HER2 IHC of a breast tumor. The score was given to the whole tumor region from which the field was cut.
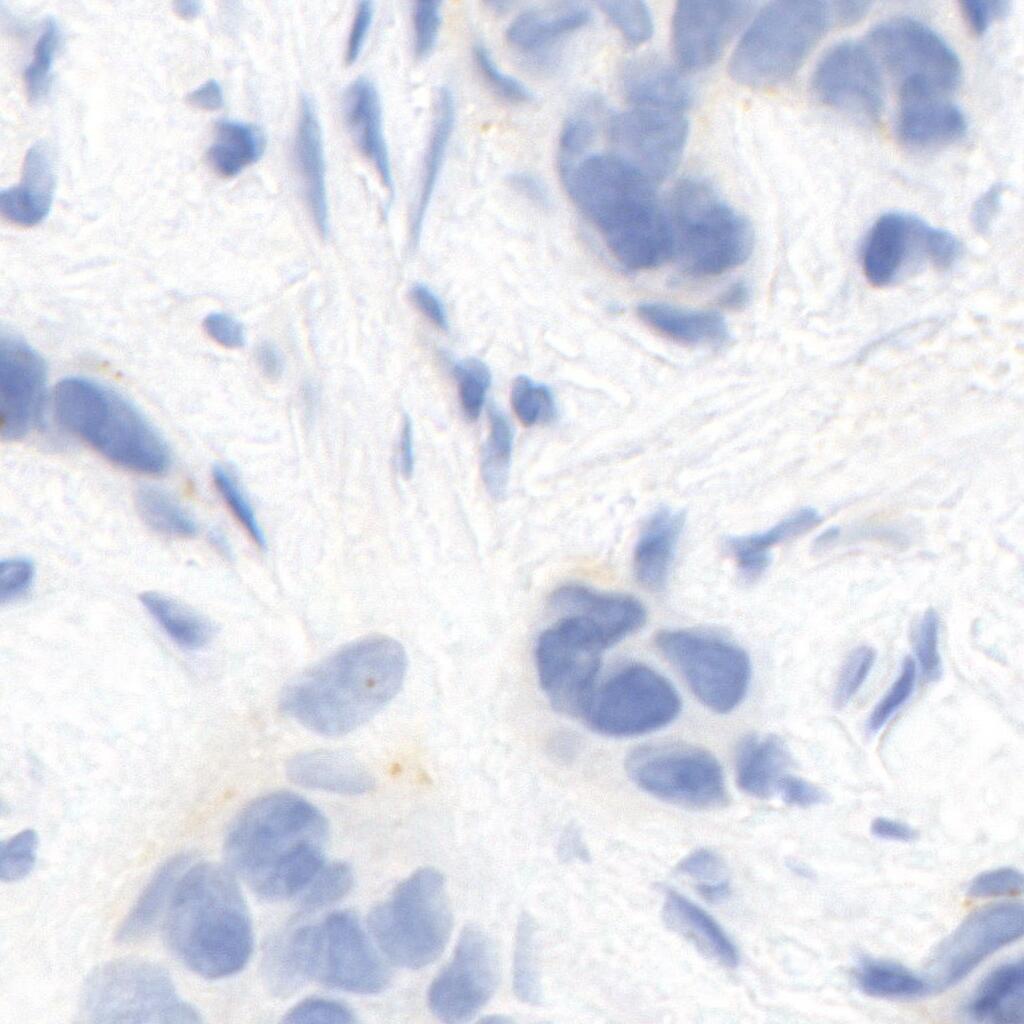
Region's HER2 IHC score: 0
Interpretation: negative